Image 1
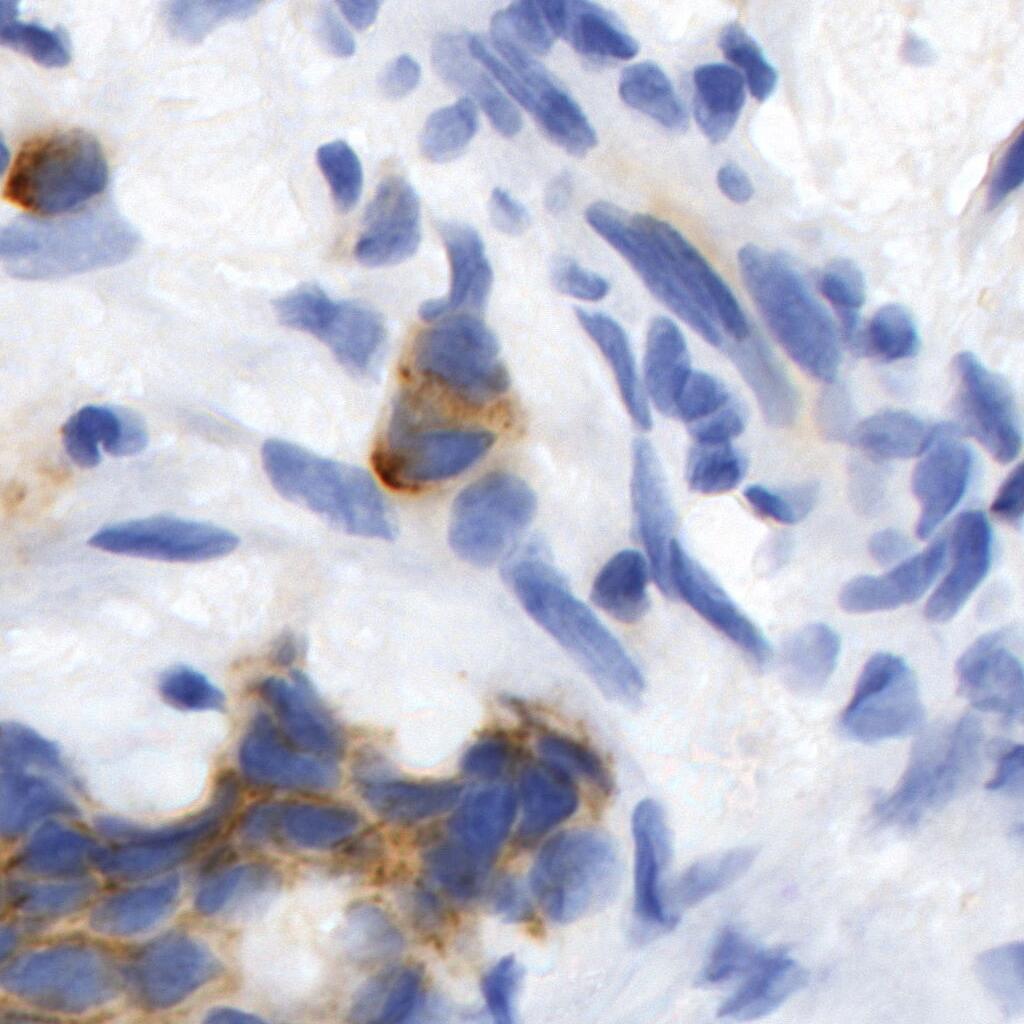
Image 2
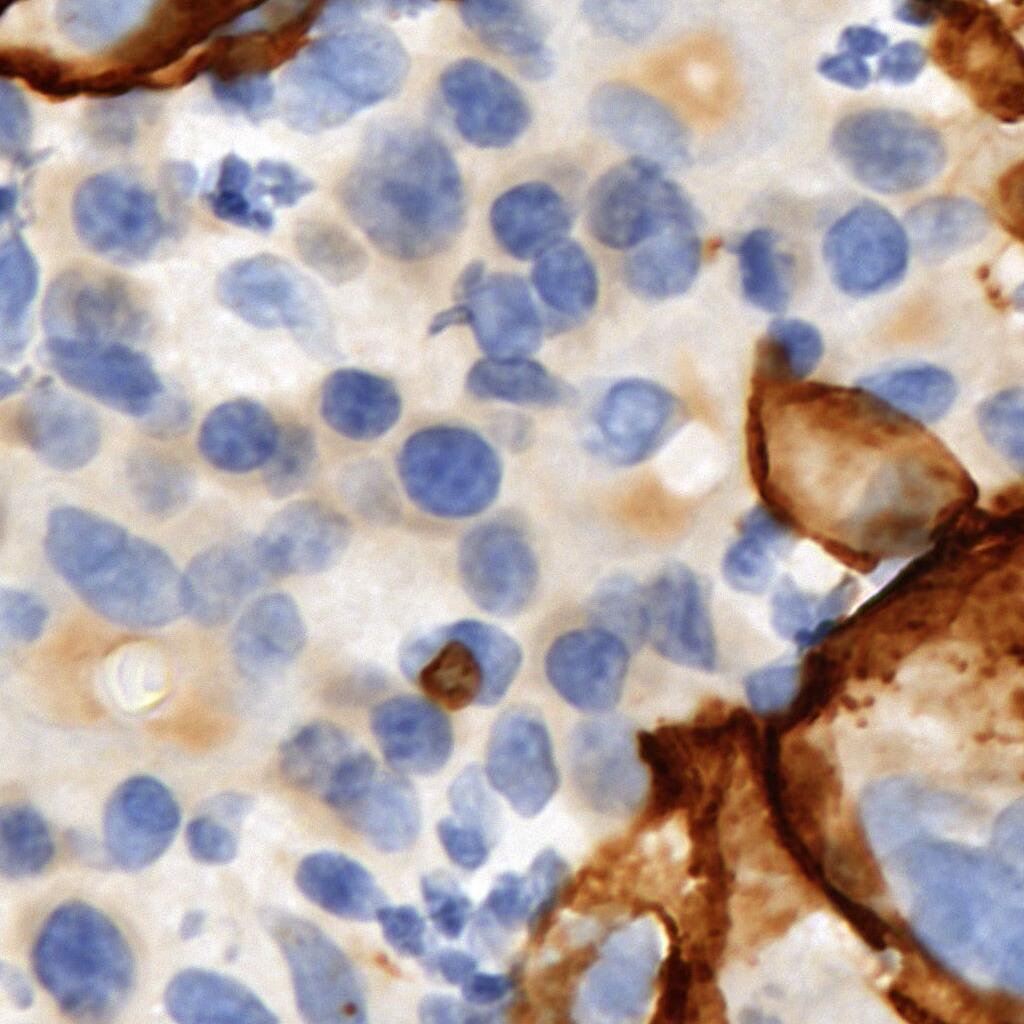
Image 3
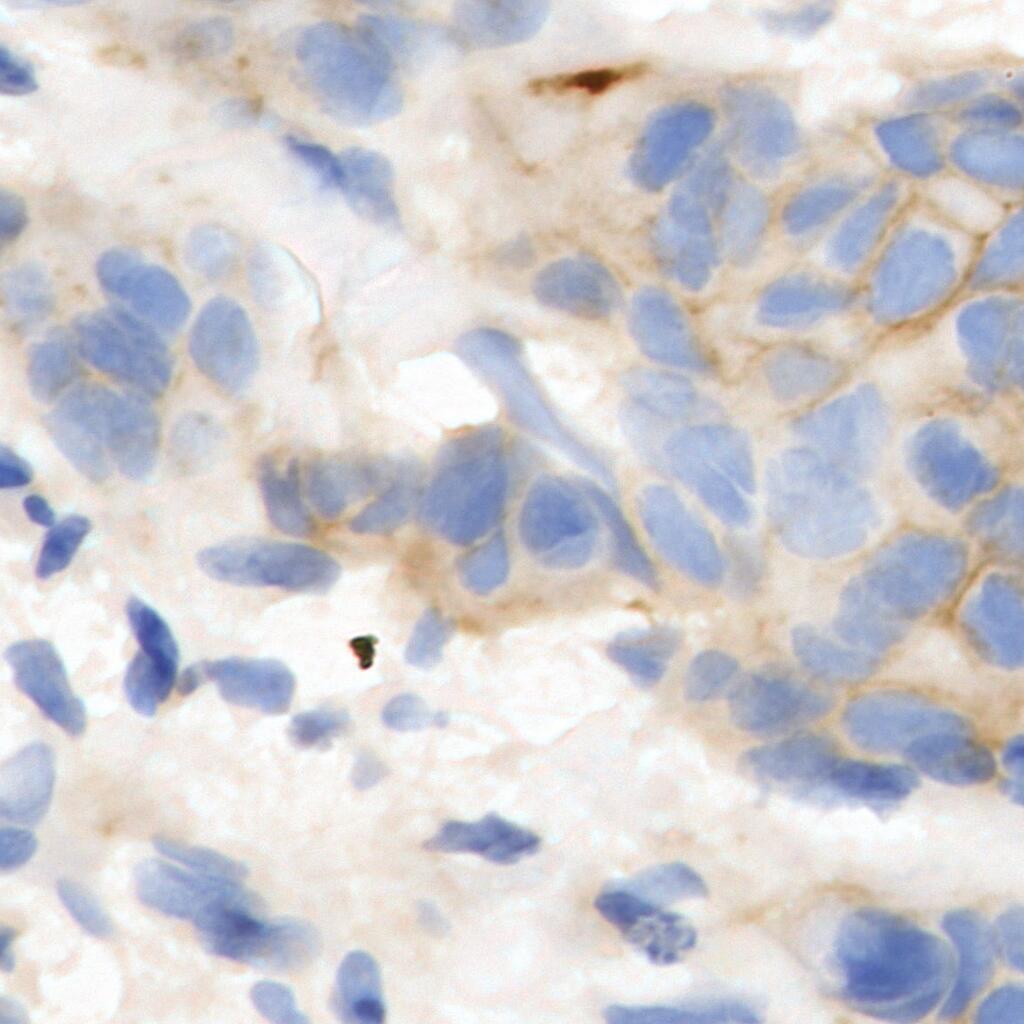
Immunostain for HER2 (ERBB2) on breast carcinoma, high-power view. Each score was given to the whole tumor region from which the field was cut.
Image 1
The region scores 1+, which is negative.
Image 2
The region is positive for HER2 by immunohistochemistry (score 3+).
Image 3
IHC score of the tumor region: 1+ (negative).